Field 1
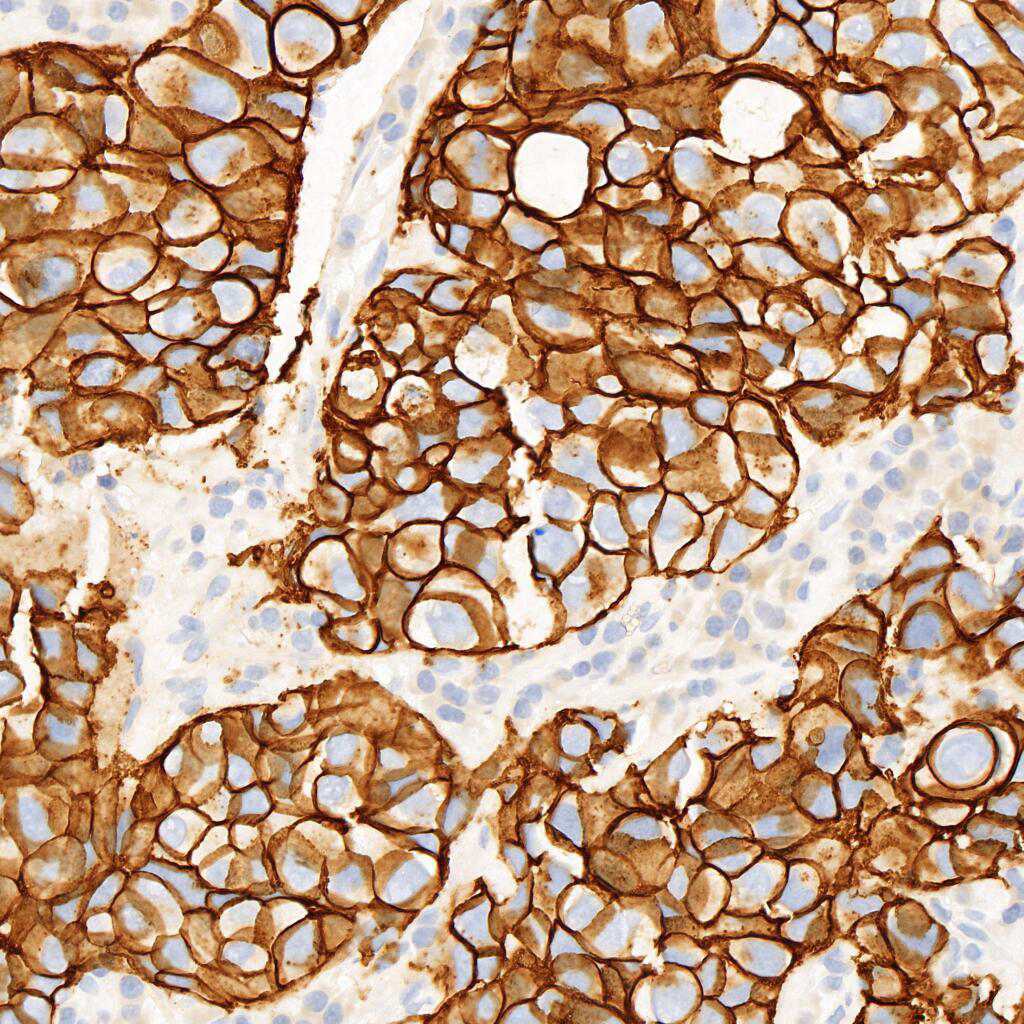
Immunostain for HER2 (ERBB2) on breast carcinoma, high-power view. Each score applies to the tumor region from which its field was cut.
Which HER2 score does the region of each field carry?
IHC score of the tumor region: 3+, positive. This score means strong, complete circumferential membrane staining in more than 10% of tumor cells.
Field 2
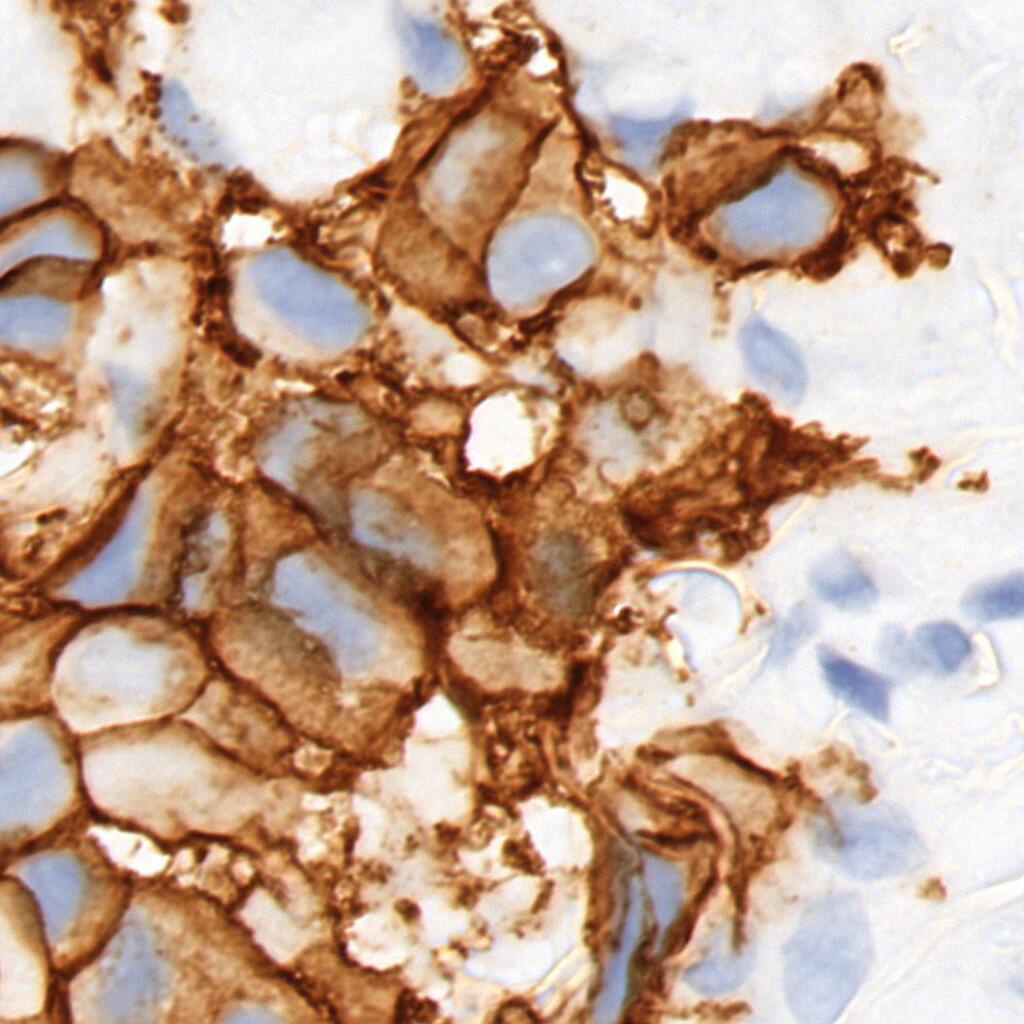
IHC score of the tumor region: 3+ (positive).
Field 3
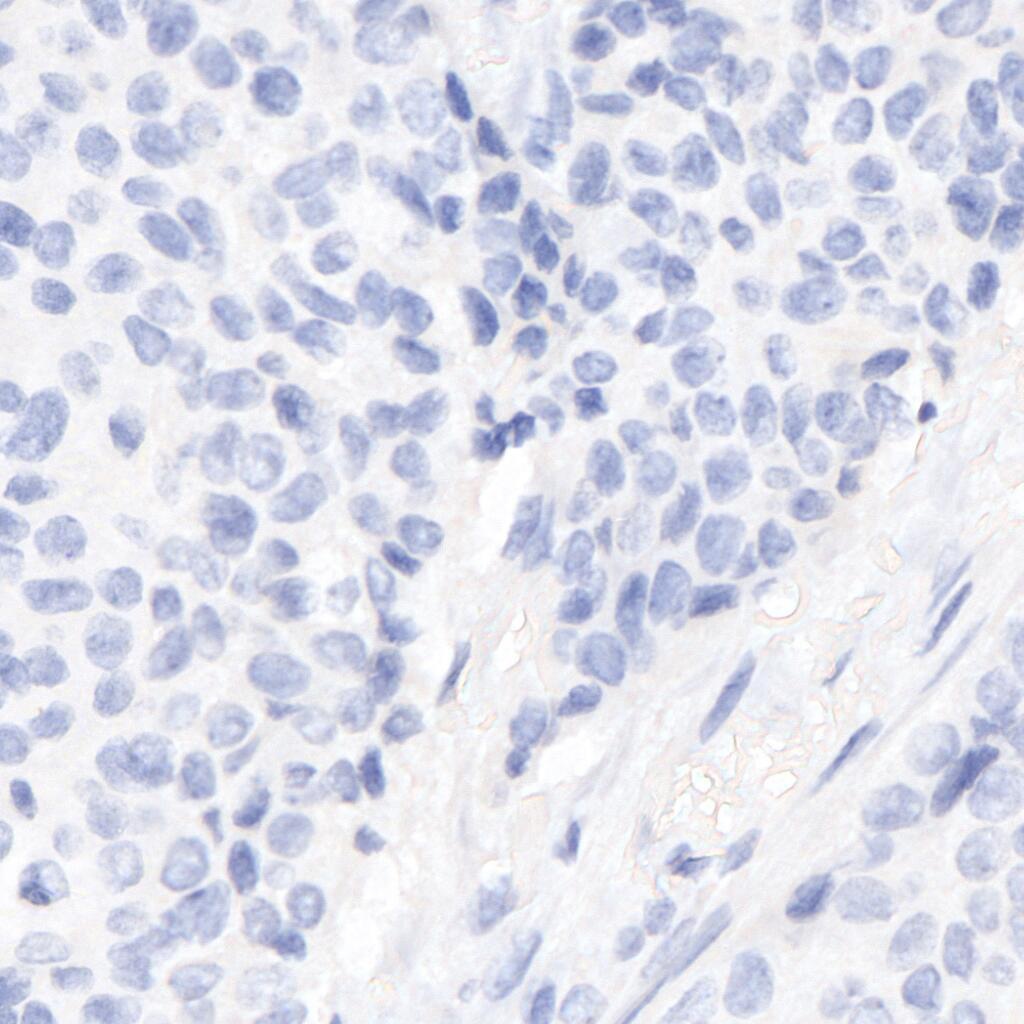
IHC score of the tumor region: 0, negative.